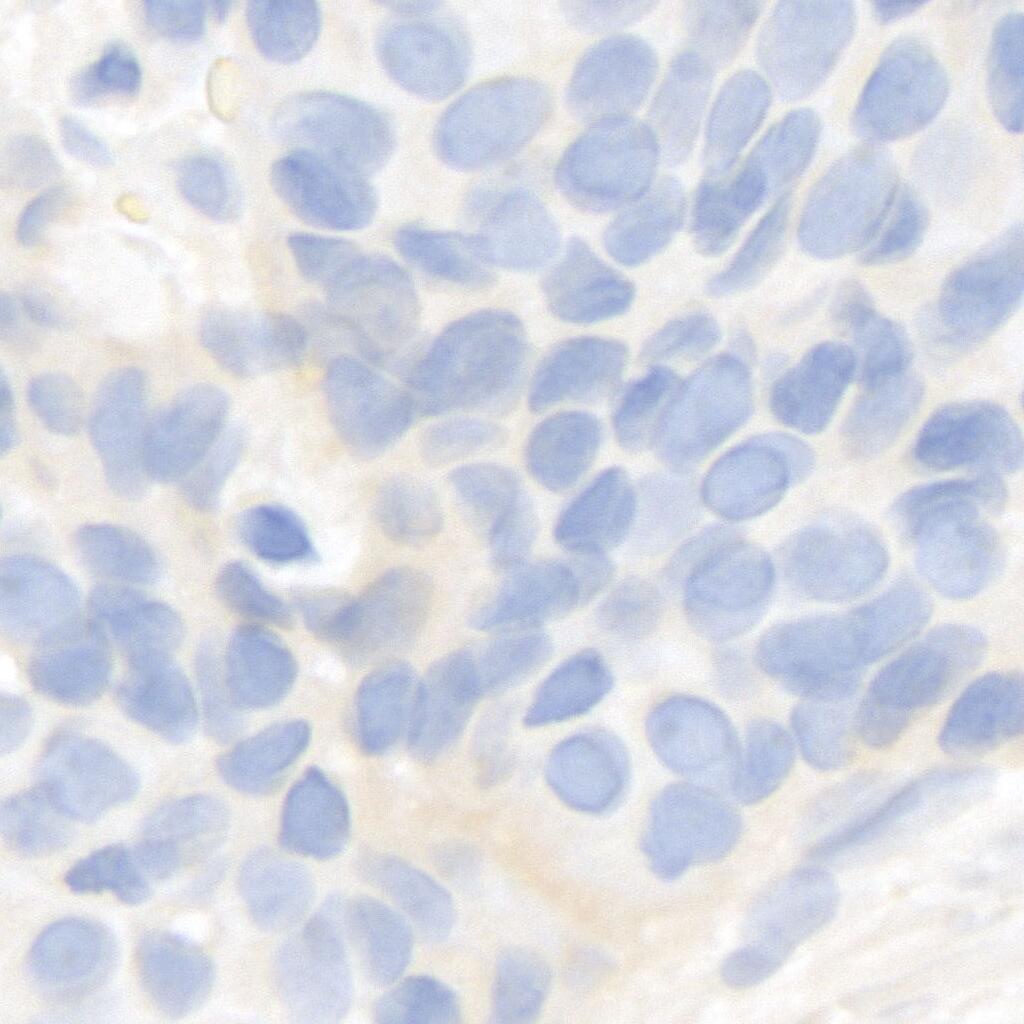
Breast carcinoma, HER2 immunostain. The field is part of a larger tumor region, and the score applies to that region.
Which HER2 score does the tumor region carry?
Region's HER2 IHC score: 0 (negative).